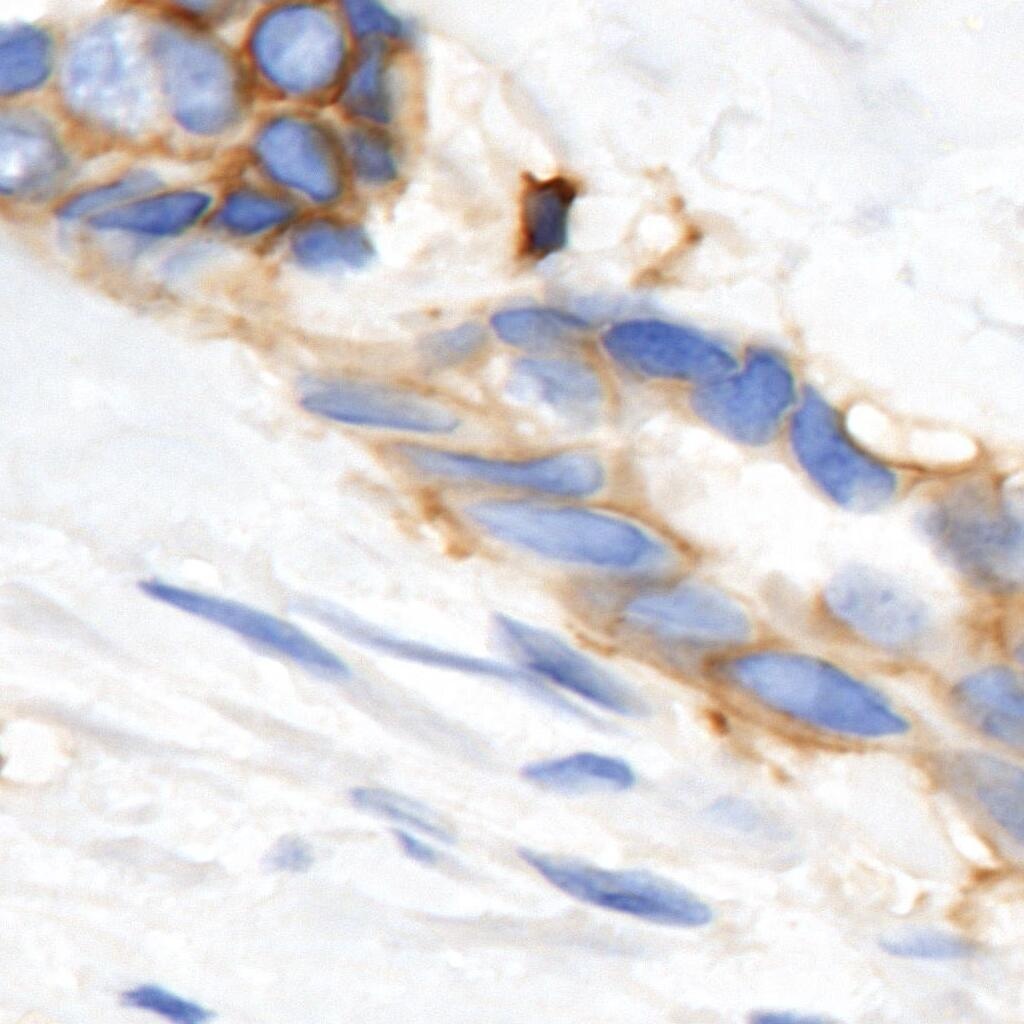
Breast cancer tissue stained for HER2.
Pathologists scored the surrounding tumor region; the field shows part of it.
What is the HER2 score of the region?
Region's HER2 IHC score: 2+, equivocal. One field does not decide a patient's score, which is read over all tumor cells in the specimen.